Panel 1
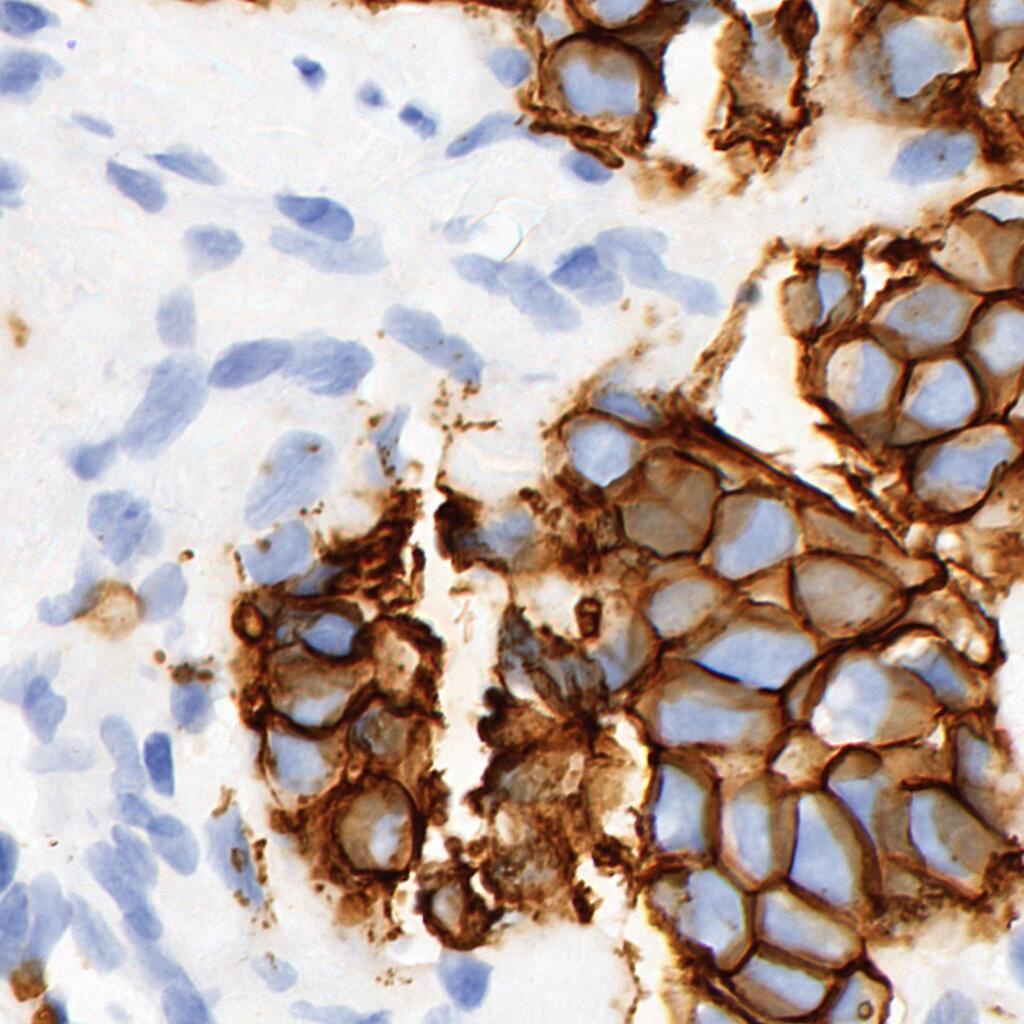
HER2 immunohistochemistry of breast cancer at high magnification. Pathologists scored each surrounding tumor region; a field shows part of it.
Region's HER2 IHC score: 3+, positive. This score means strong, complete circumferential membrane staining in more than 10% of tumor cells. A patient's HER2 score is read over the whole tumor, not one field.
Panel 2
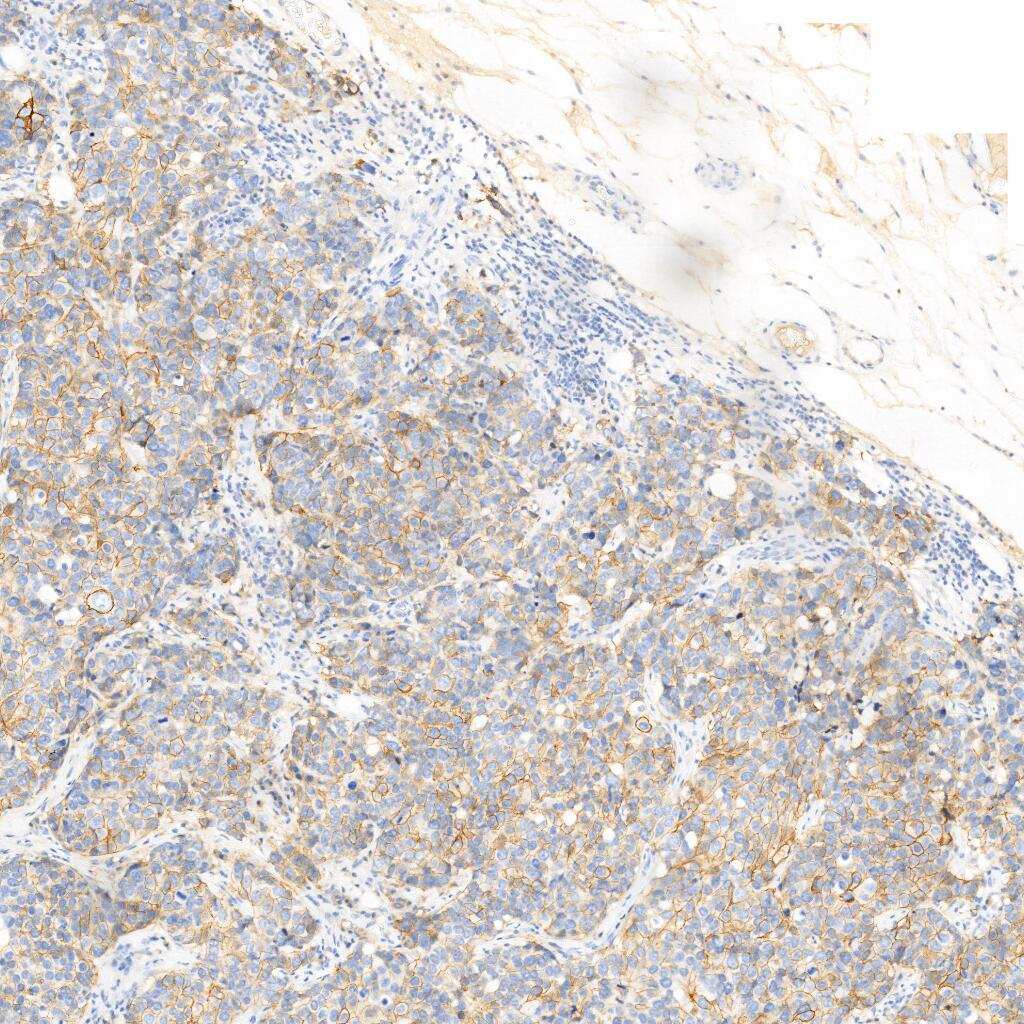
IHC score of the tumor region: 2+, equivocal.